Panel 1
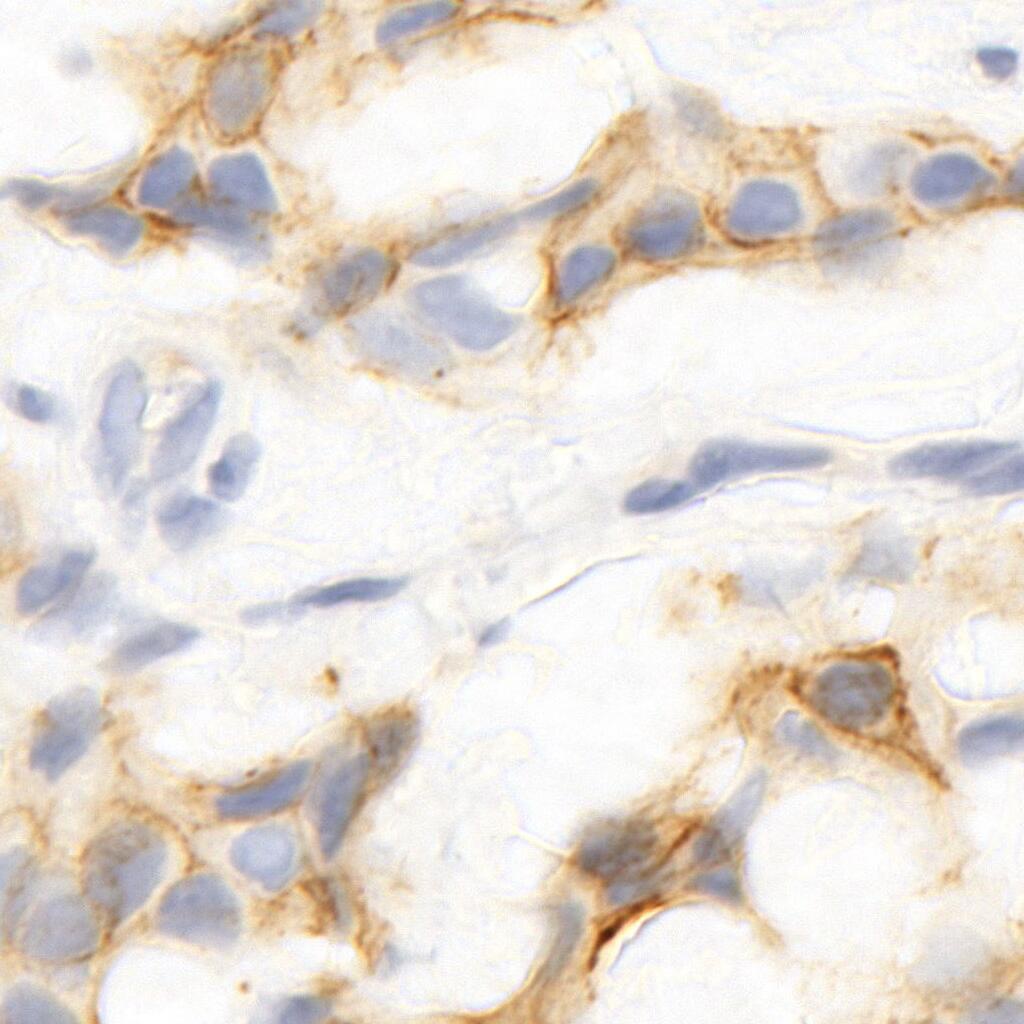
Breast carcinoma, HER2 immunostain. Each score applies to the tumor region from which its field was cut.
The region scores 1+, which is negative.
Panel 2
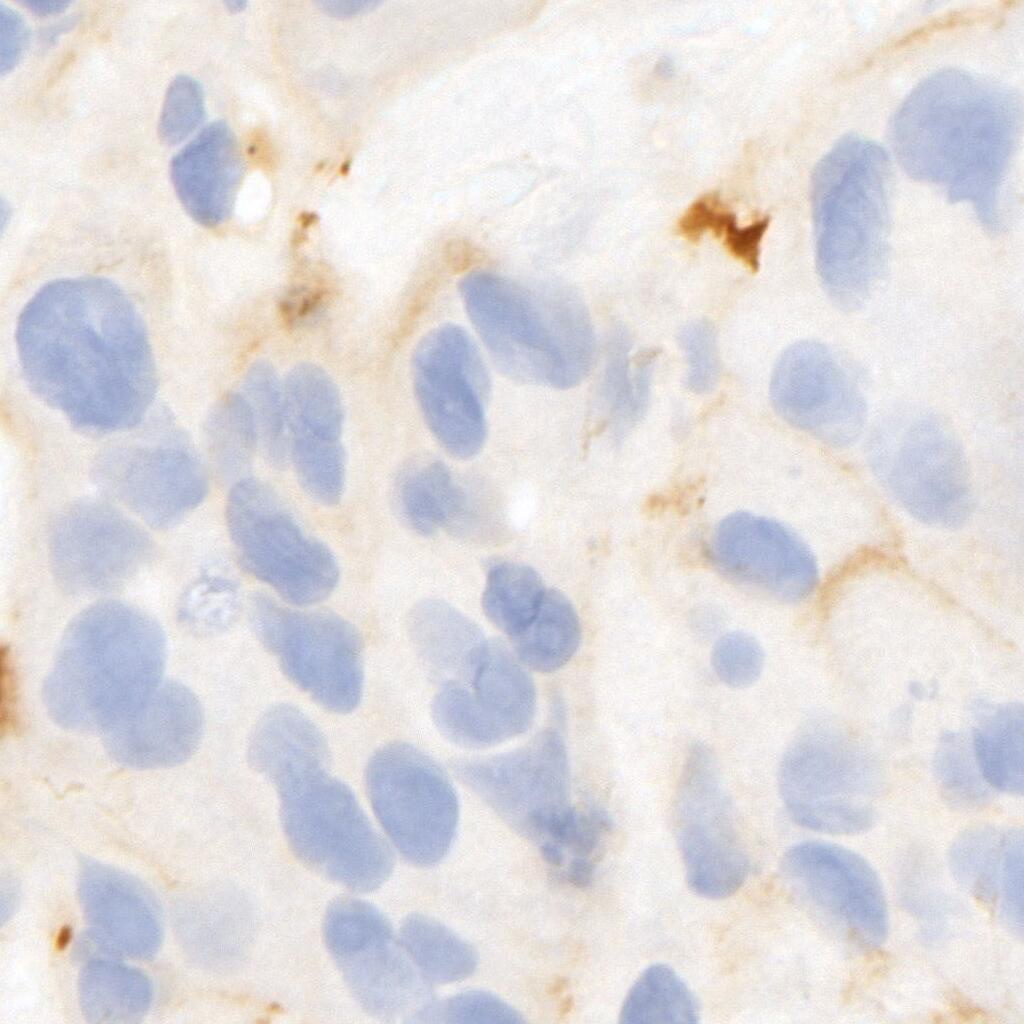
The region is negative for HER2 by immunohistochemistry (score 1+).